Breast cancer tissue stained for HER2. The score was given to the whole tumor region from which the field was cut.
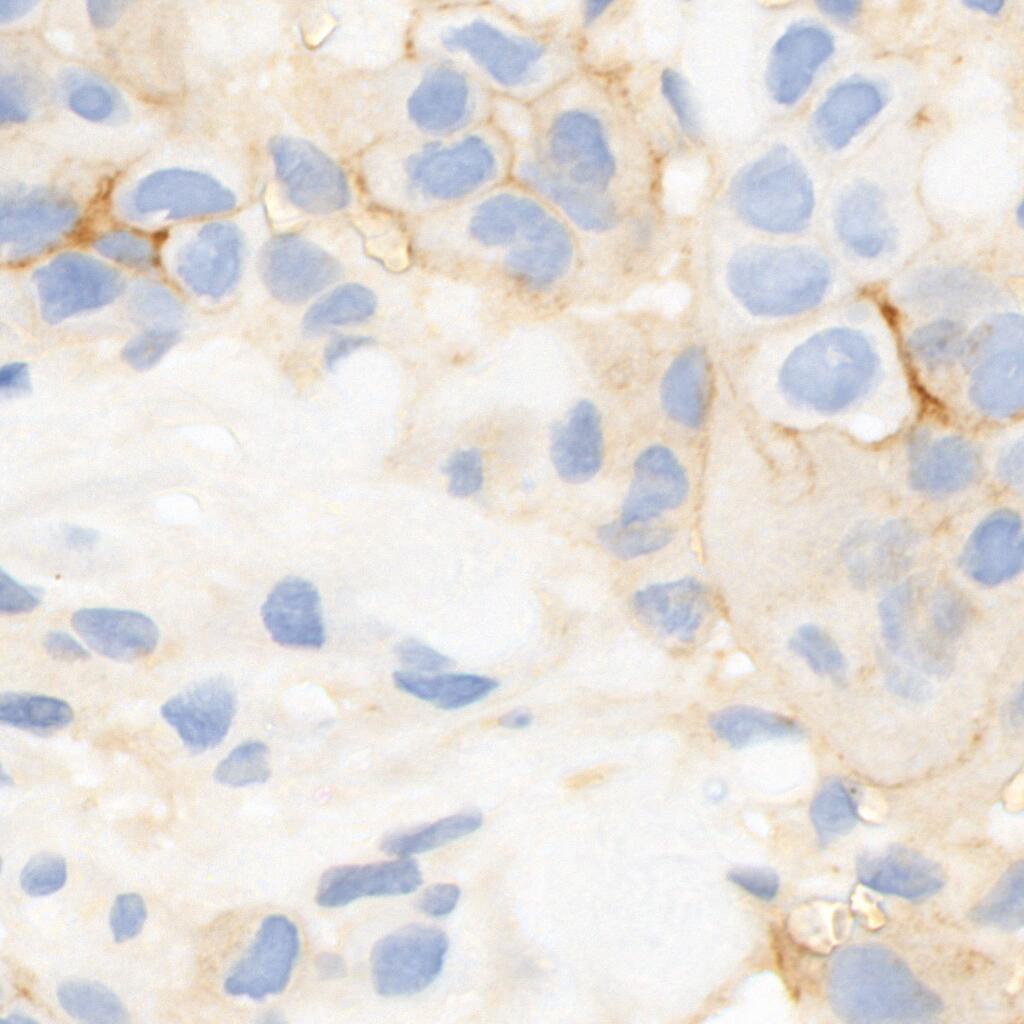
{"region_her2_score": "1+", "interpretation": "negative"}